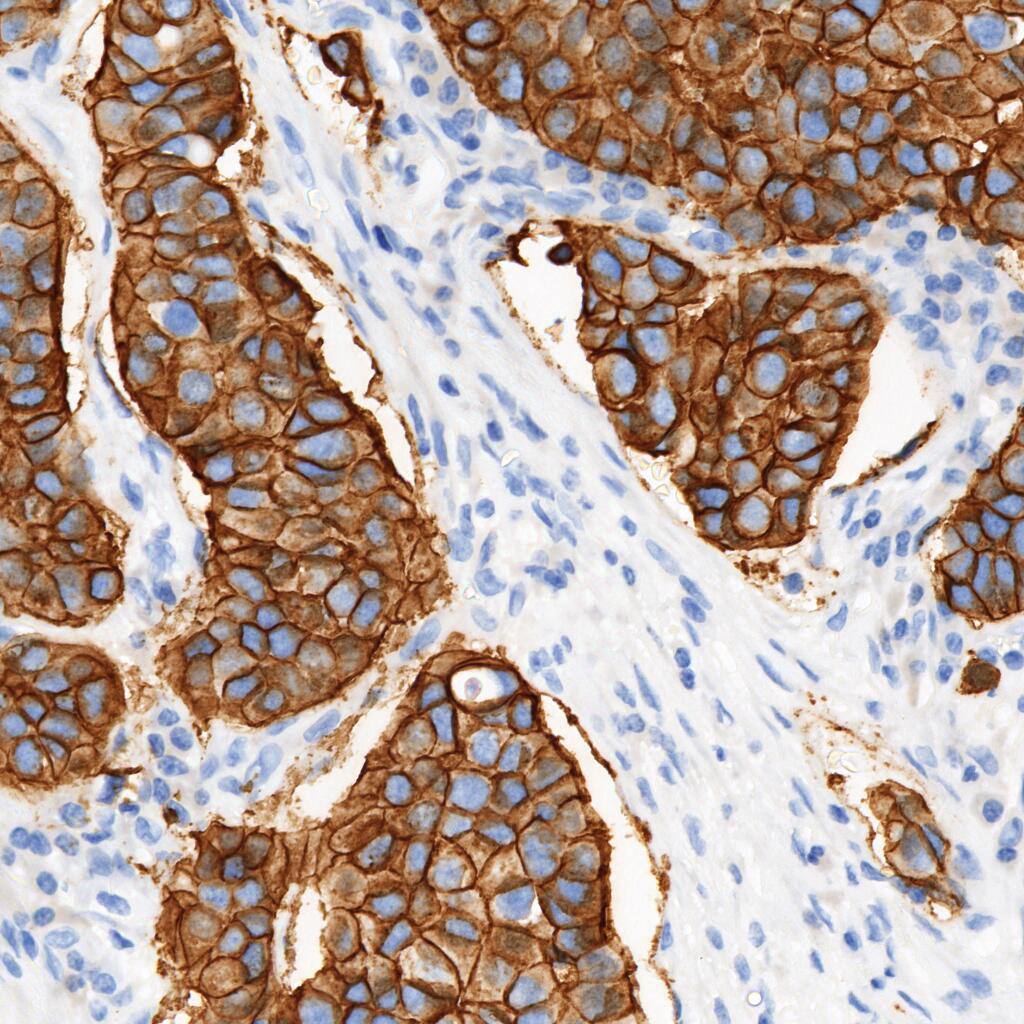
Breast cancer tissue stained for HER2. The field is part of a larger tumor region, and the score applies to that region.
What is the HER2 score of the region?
The region is positive for HER2 by immunohistochemistry (score 3+). A patient's HER2 score is read over the whole tumor, not one field.